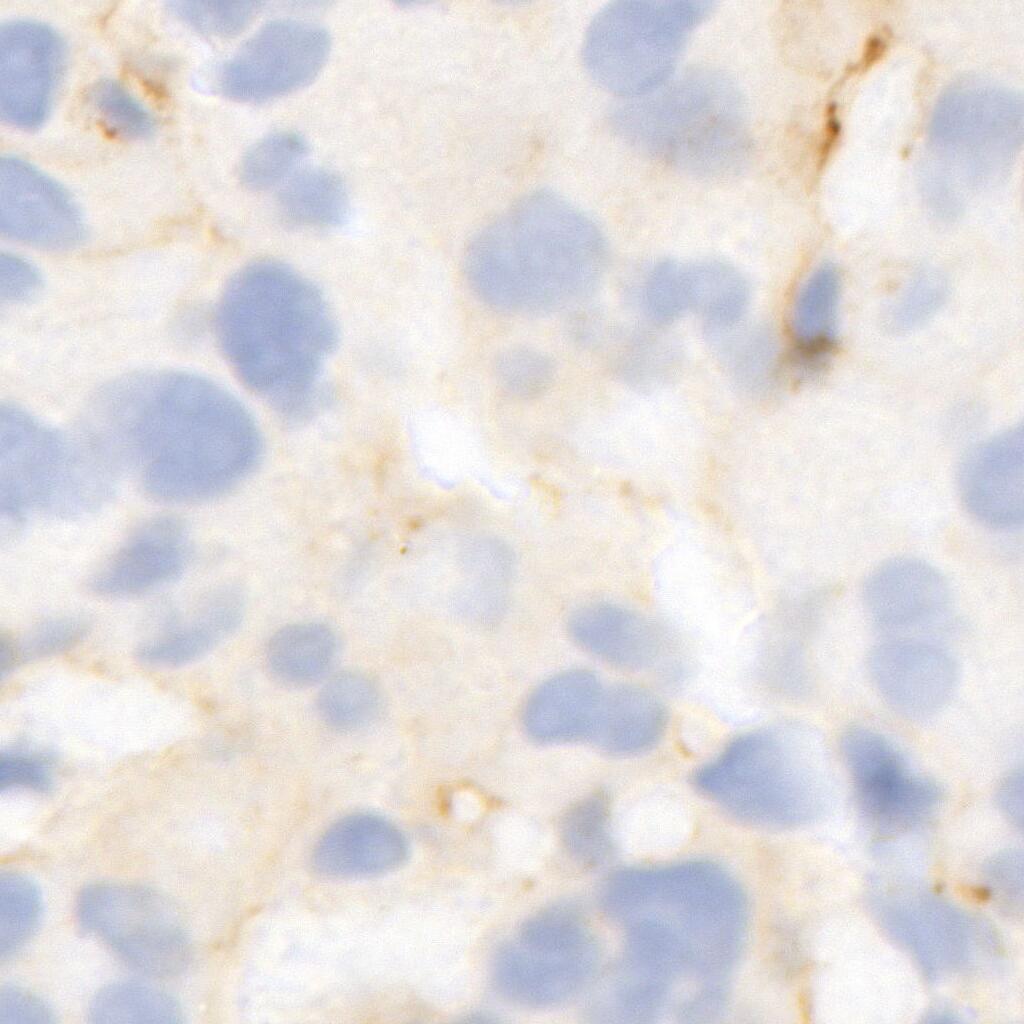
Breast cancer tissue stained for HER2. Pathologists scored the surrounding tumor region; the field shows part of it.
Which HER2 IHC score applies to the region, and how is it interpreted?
The region scores 1+, a score defined as faint or weak, incomplete membrane staining. The result is negative.